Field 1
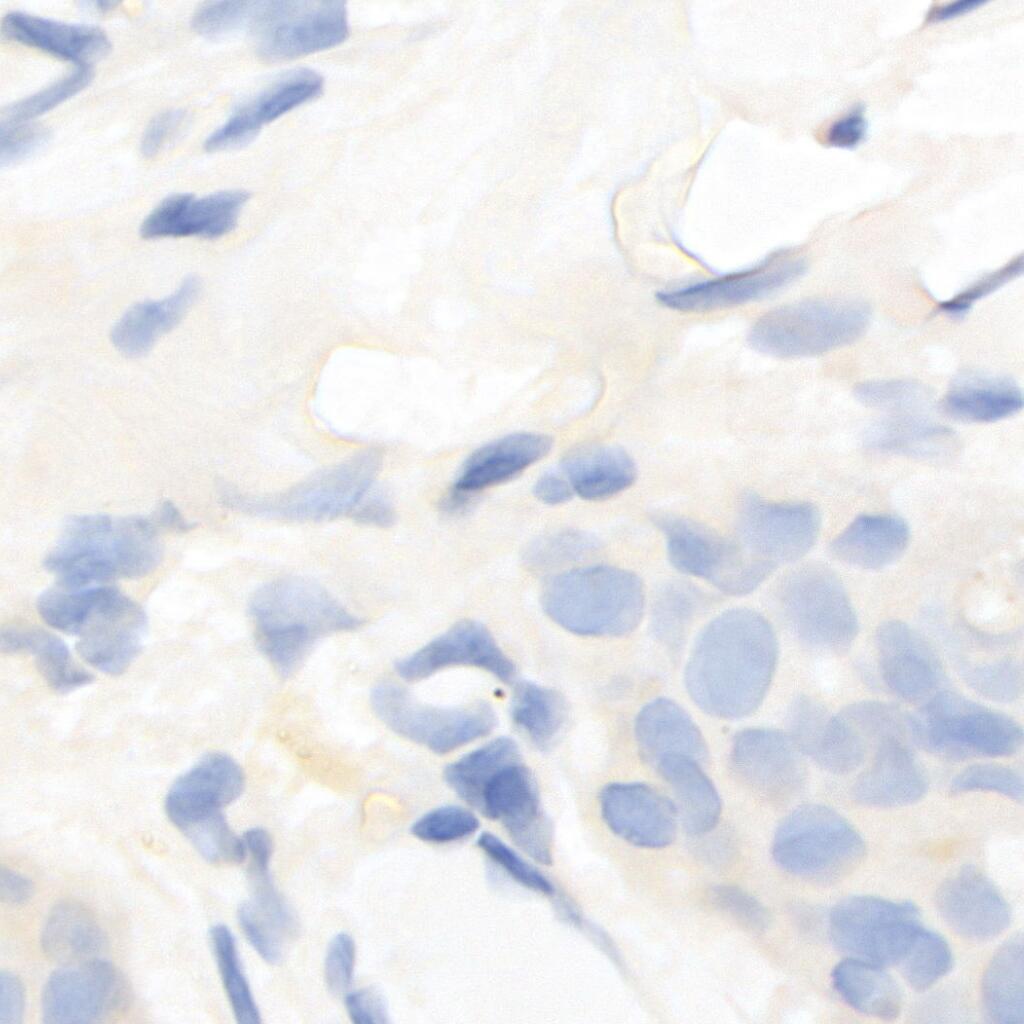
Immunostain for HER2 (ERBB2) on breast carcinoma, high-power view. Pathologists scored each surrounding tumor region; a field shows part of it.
{"region_her2_ihc_score": "0", "interpretation": "negative"}
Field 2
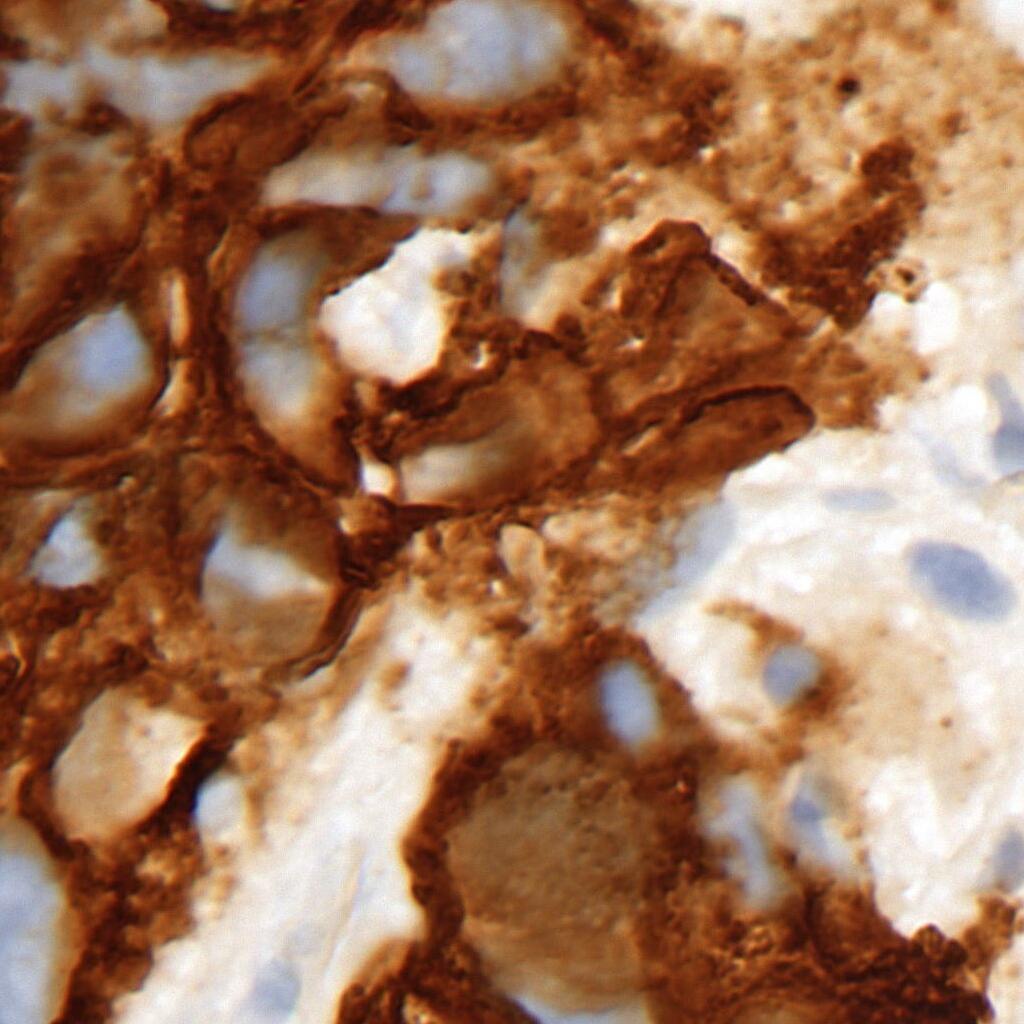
{"region_her2_score": "3+", "interpretation": "positive"}
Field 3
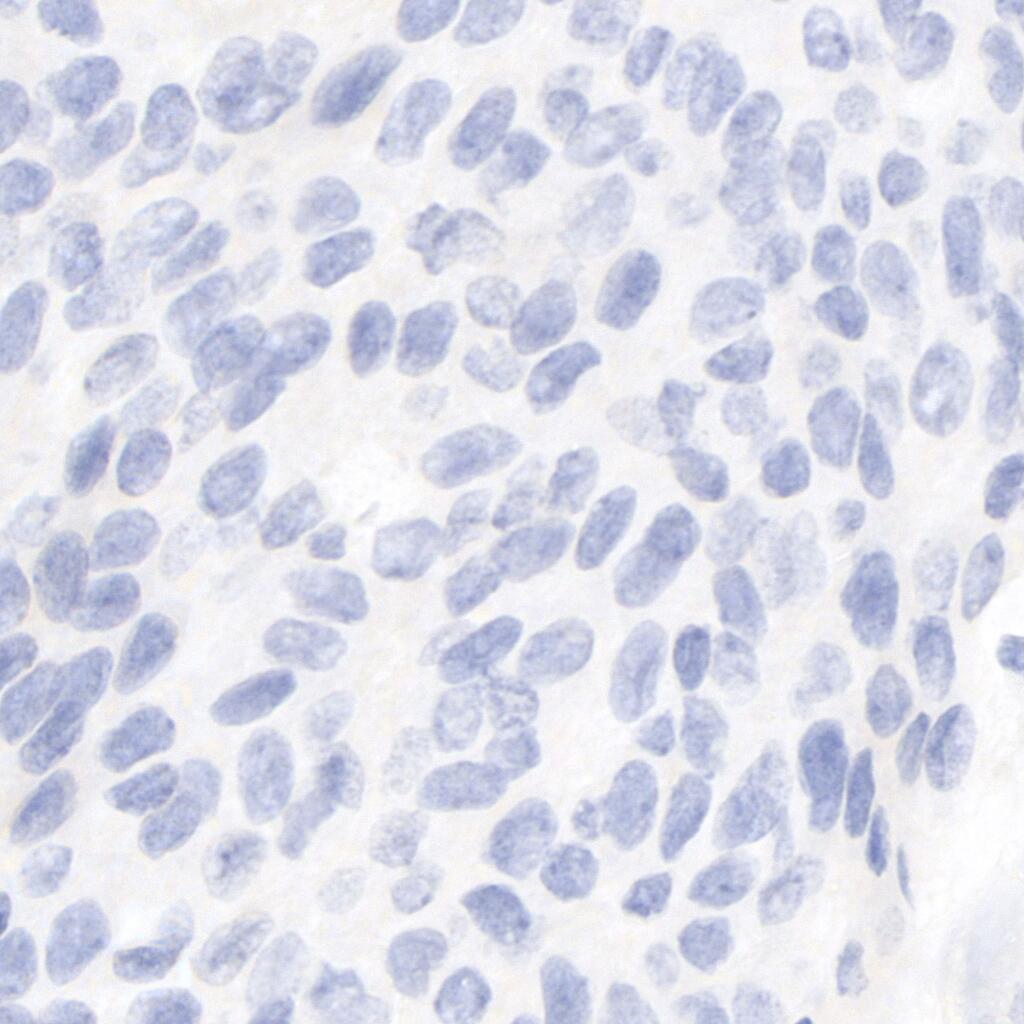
{"region_her2_score": "0", "interpretation": "negative"}